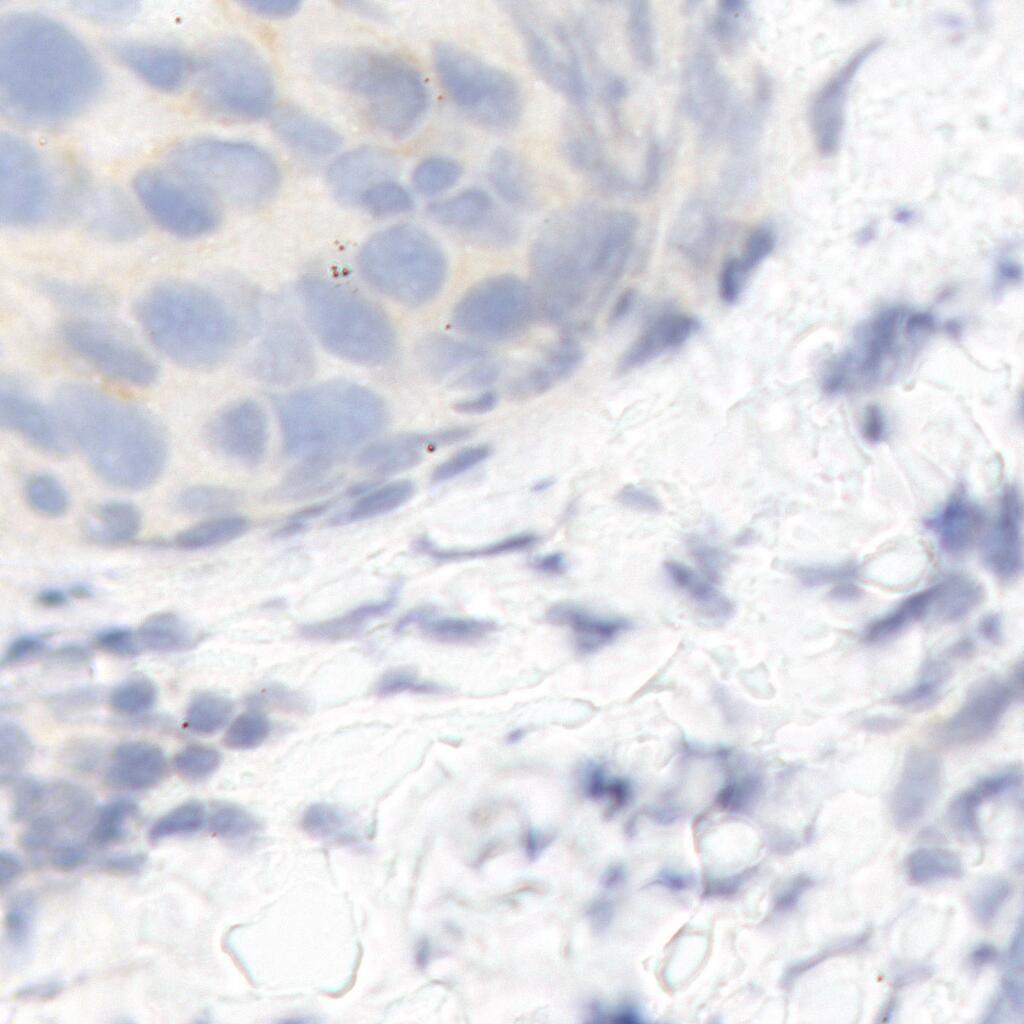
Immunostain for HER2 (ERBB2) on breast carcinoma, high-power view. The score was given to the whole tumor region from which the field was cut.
The region is negative for HER2 by immunohistochemistry (score 0).